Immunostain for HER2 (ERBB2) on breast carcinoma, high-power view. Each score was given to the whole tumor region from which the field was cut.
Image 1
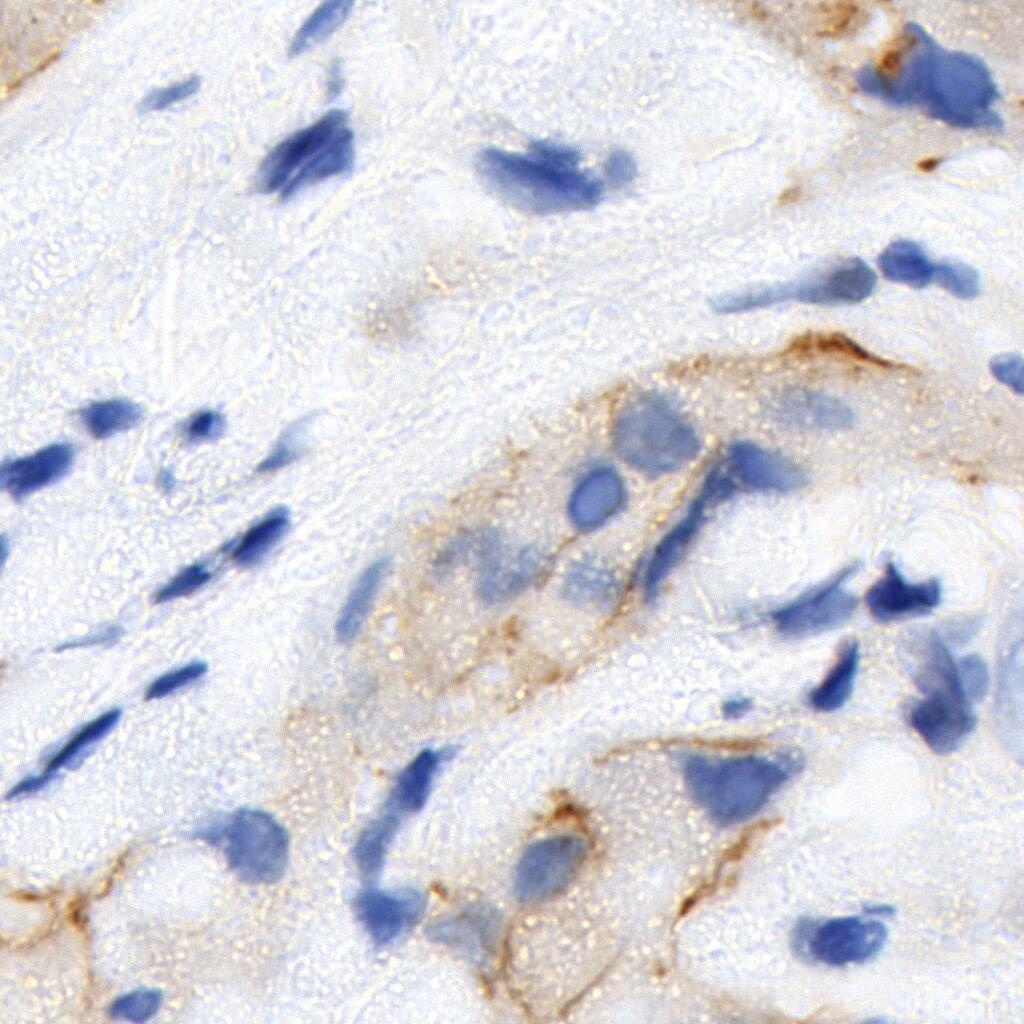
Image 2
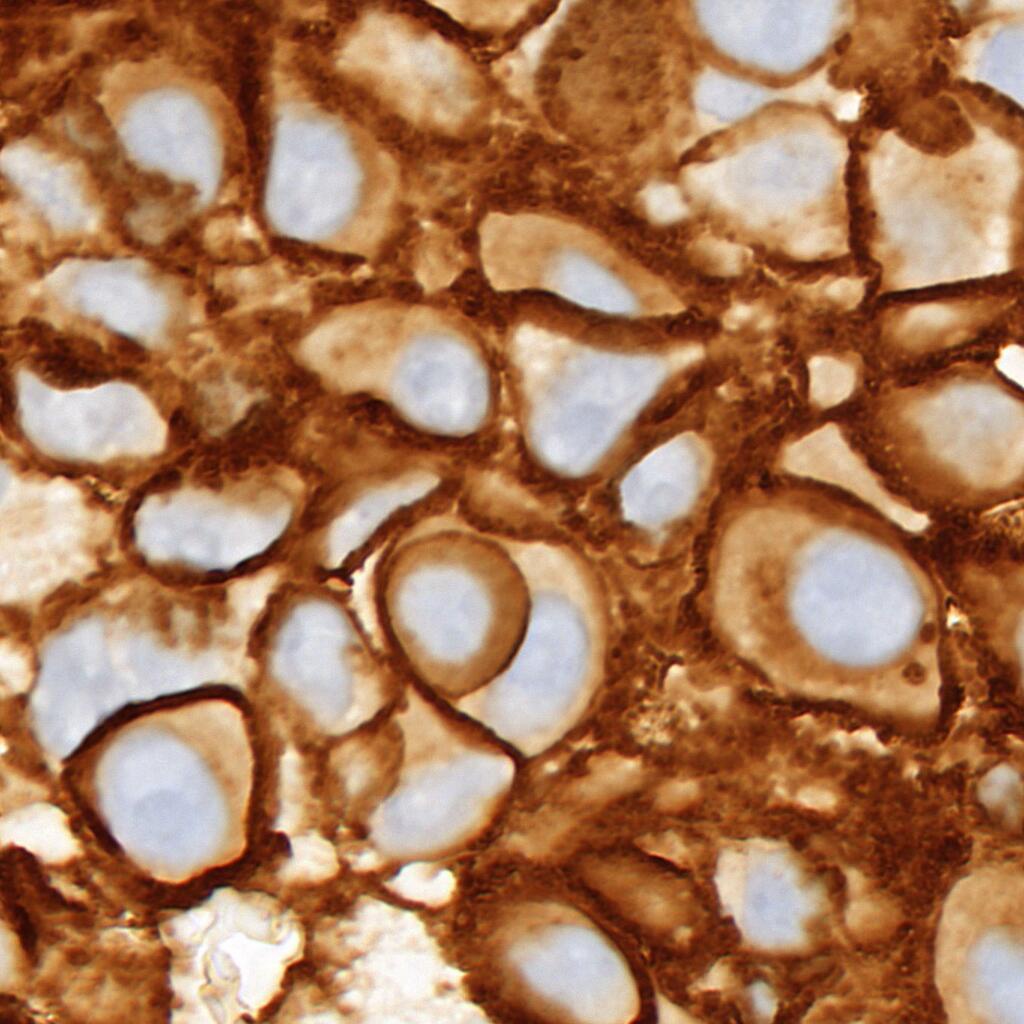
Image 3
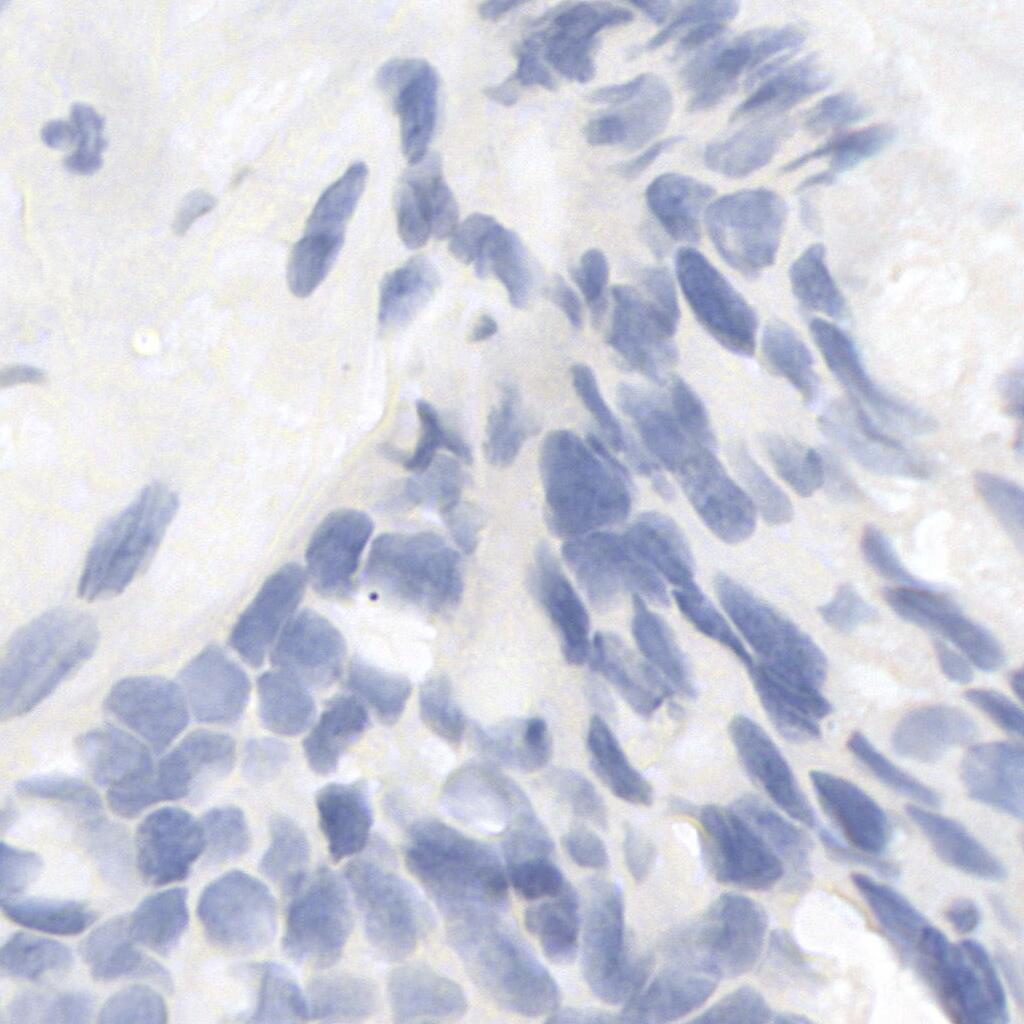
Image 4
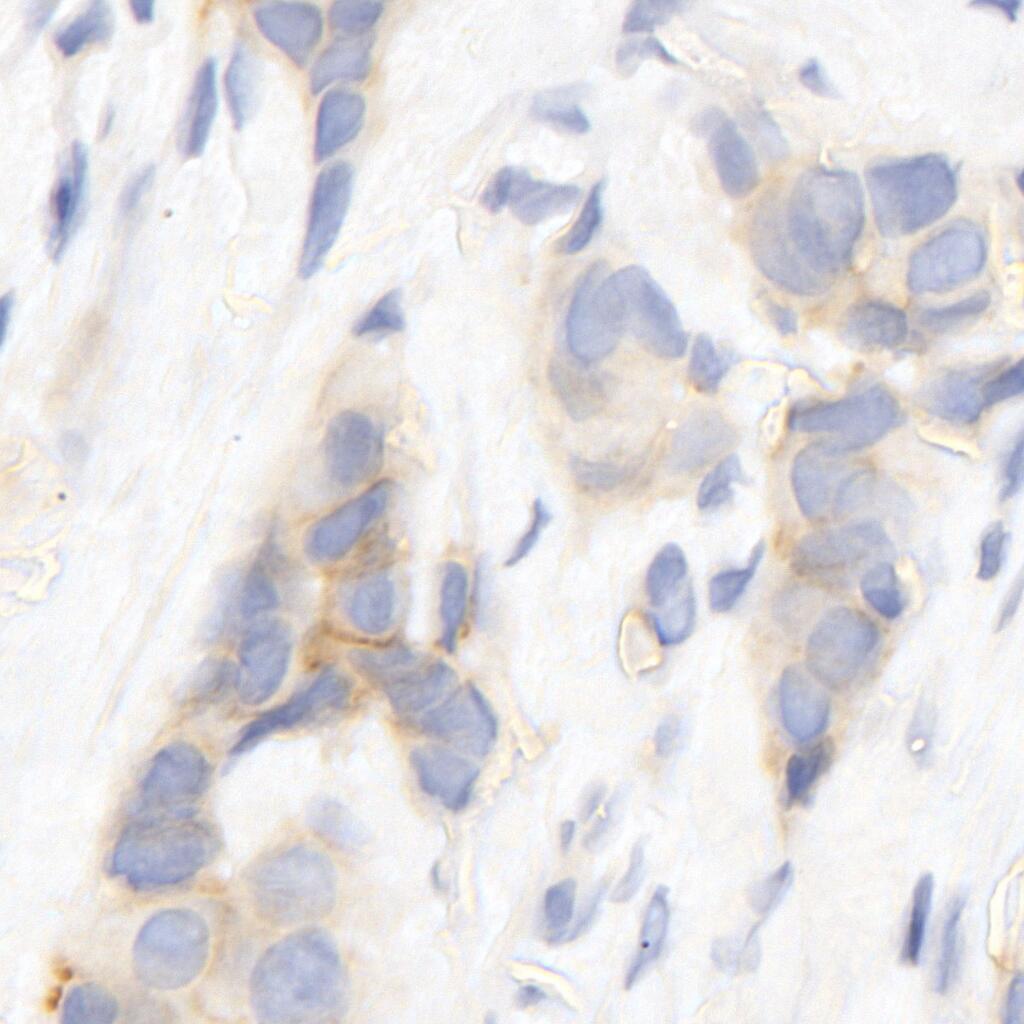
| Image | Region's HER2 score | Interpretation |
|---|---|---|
| 1 | 2+ | equivocal |
| 2 | 3+ | positive |
| 3 | 0 | negative |
| 4 | 1+ | negative |